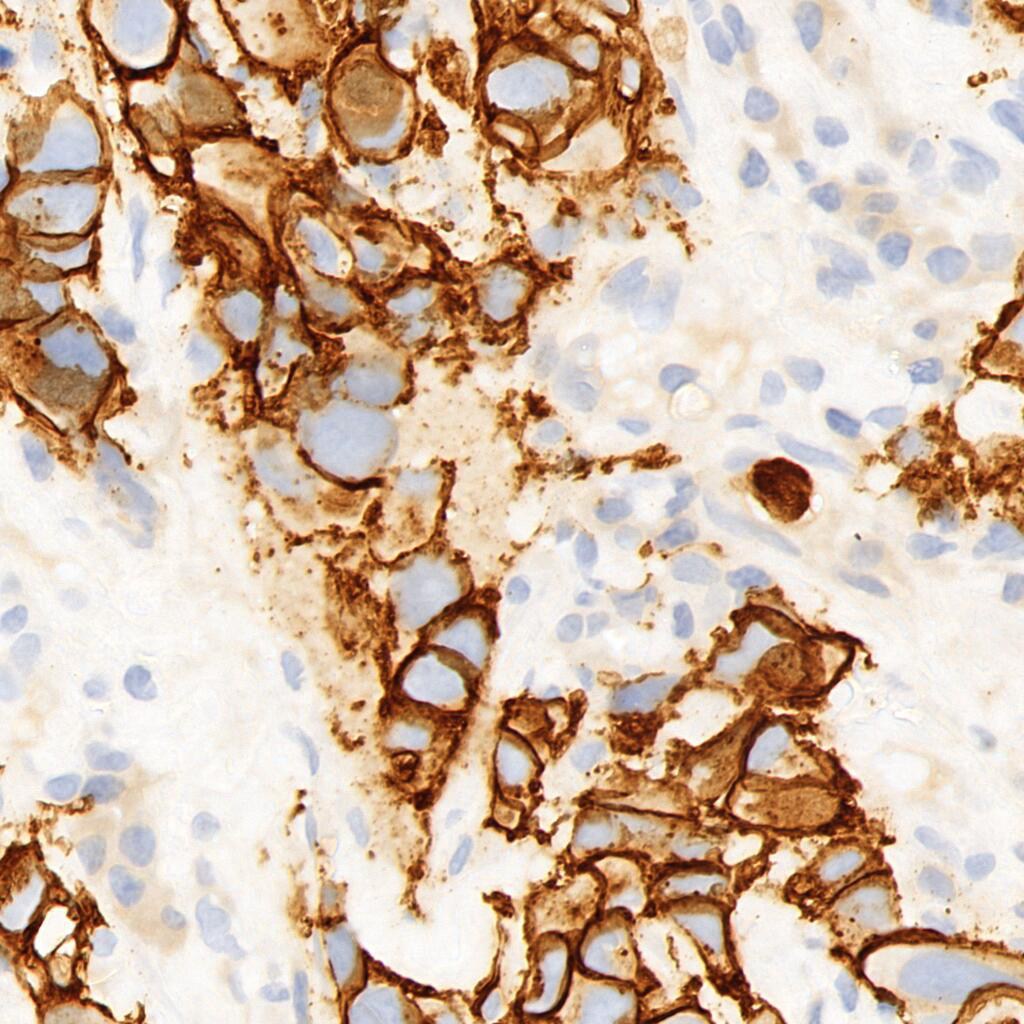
HER2 IHC of a breast tumor.
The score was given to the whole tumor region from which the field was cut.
HER2 score of the region: 3+
Interpretation: positive